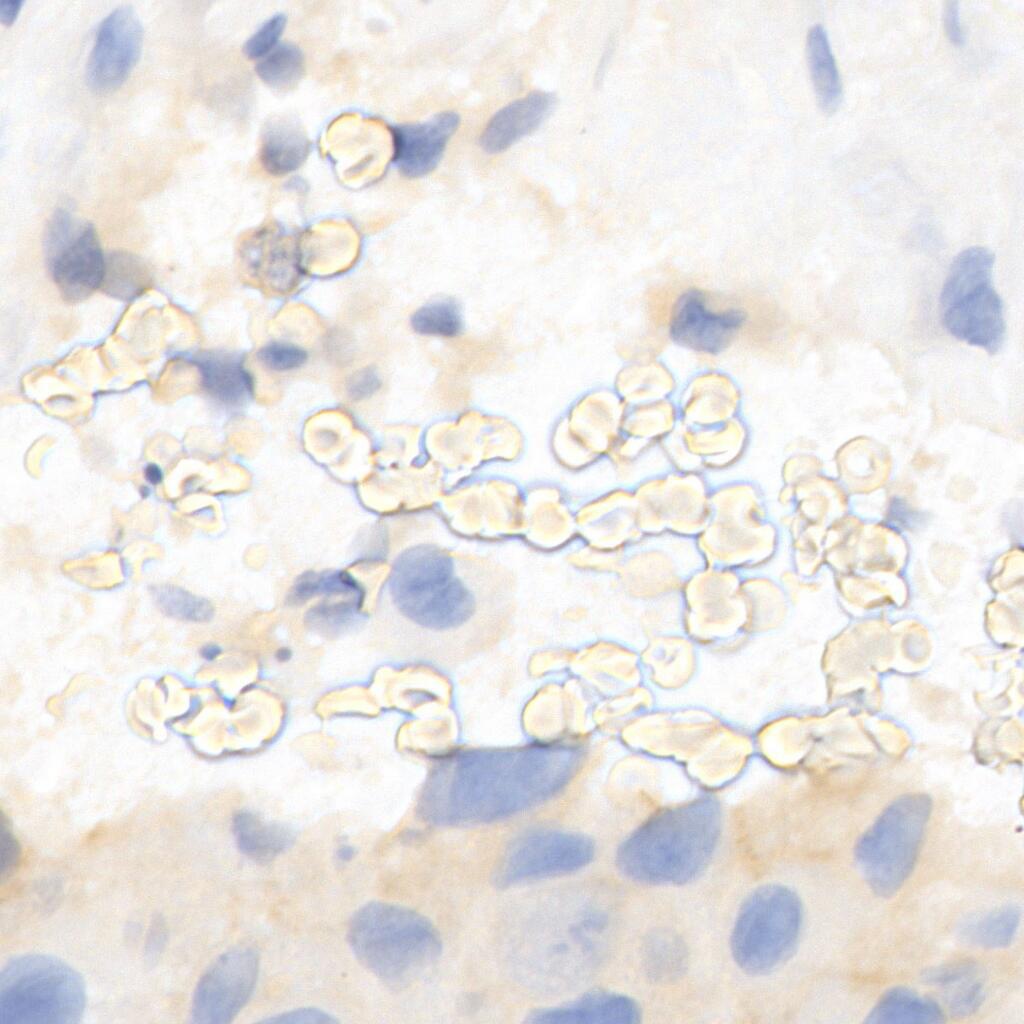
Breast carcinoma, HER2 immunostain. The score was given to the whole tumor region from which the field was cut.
{"region_her2_ihc_score": "0", "interpretation": "negative"}